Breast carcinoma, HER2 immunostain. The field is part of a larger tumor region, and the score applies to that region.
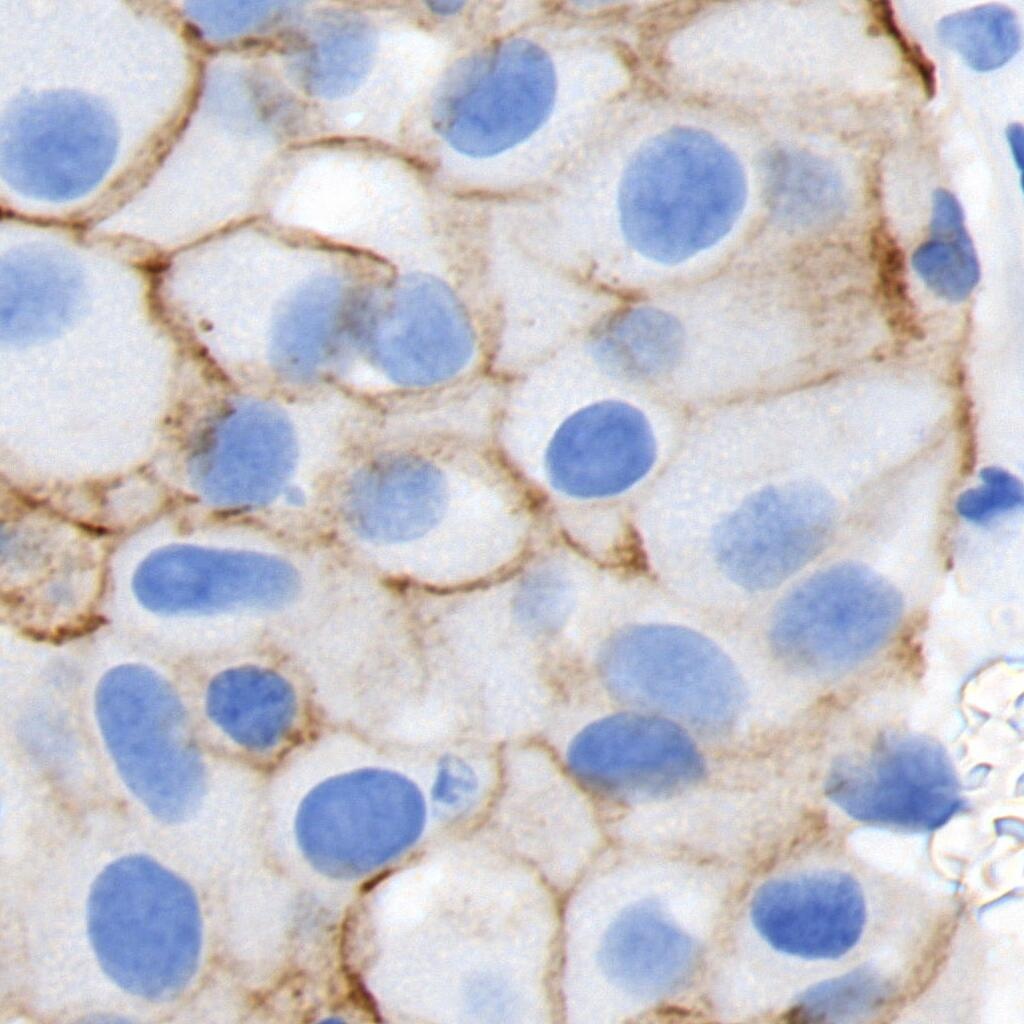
IHC score of the tumor region: 2+, equivocal.